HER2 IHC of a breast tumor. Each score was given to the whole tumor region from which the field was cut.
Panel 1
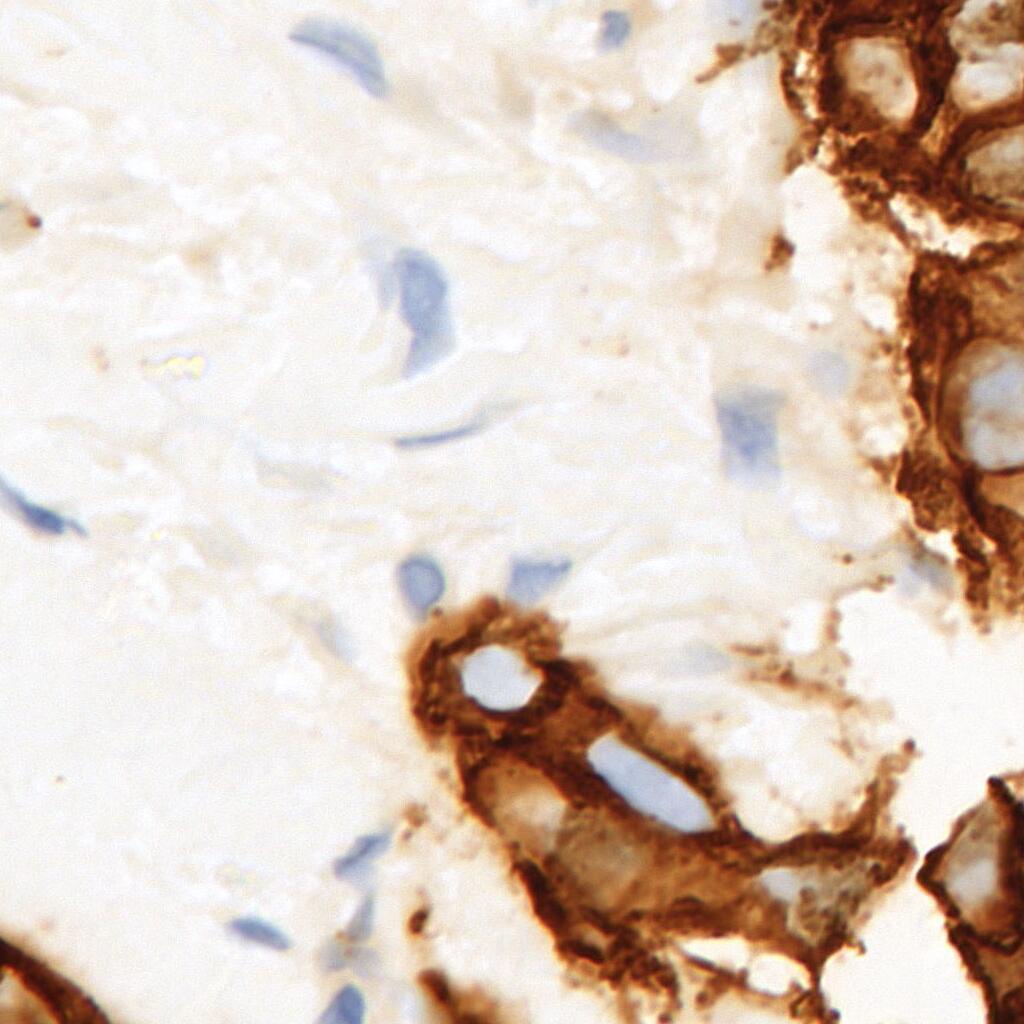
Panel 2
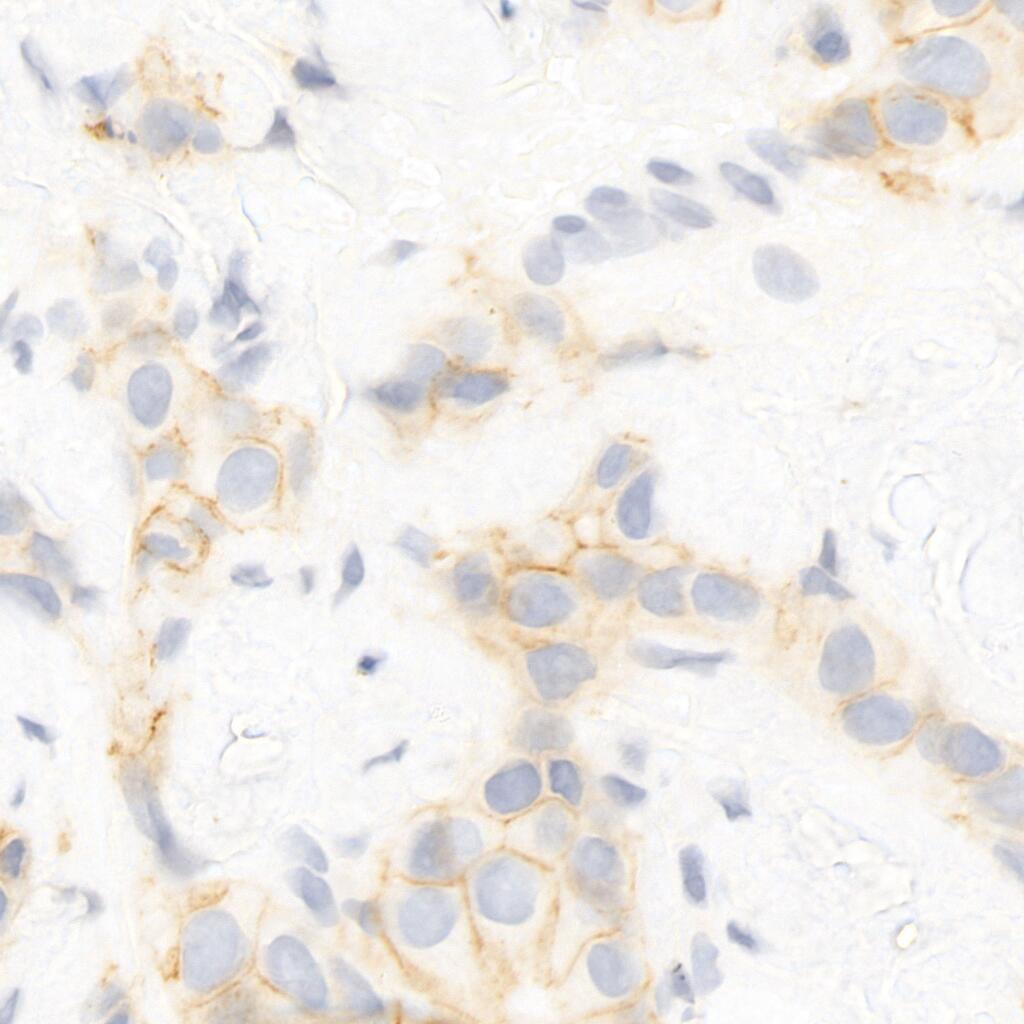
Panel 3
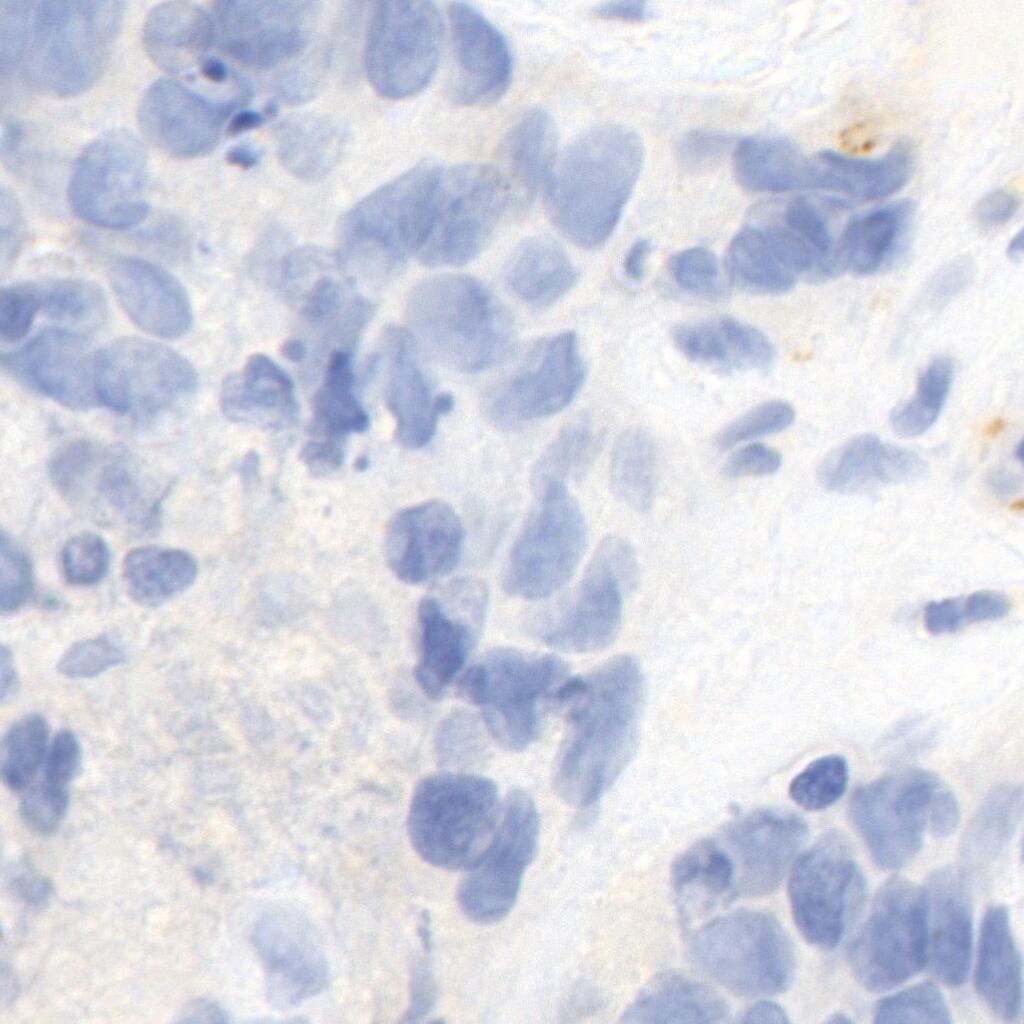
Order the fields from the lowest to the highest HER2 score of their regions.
Panel 3 (0), Panel 2 (1+), Panel 1 (3+).
Panel 1: positive.
Panel 2: negative.
Panel 3: negative.